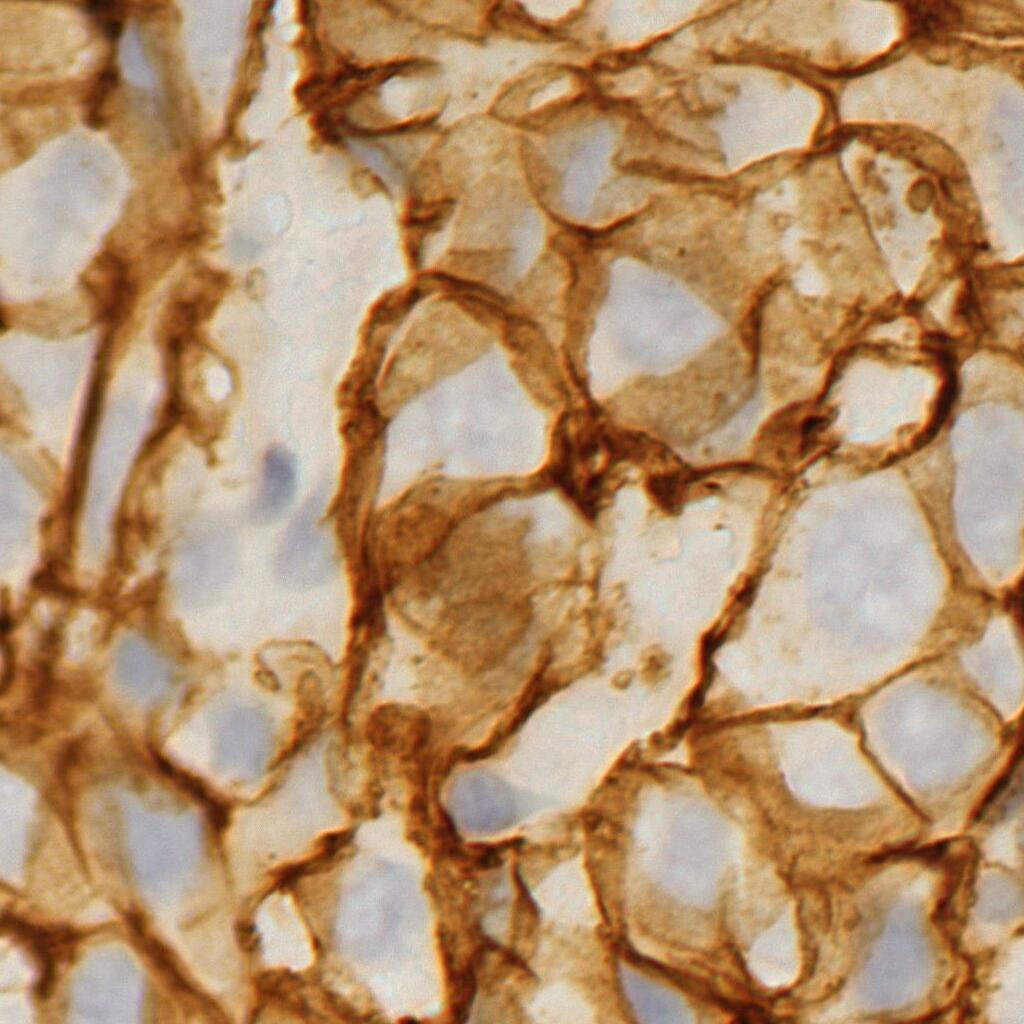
Breast carcinoma, HER2 immunostain.
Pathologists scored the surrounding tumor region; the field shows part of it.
HER2 score of the region: 3+
Interpretation: positive